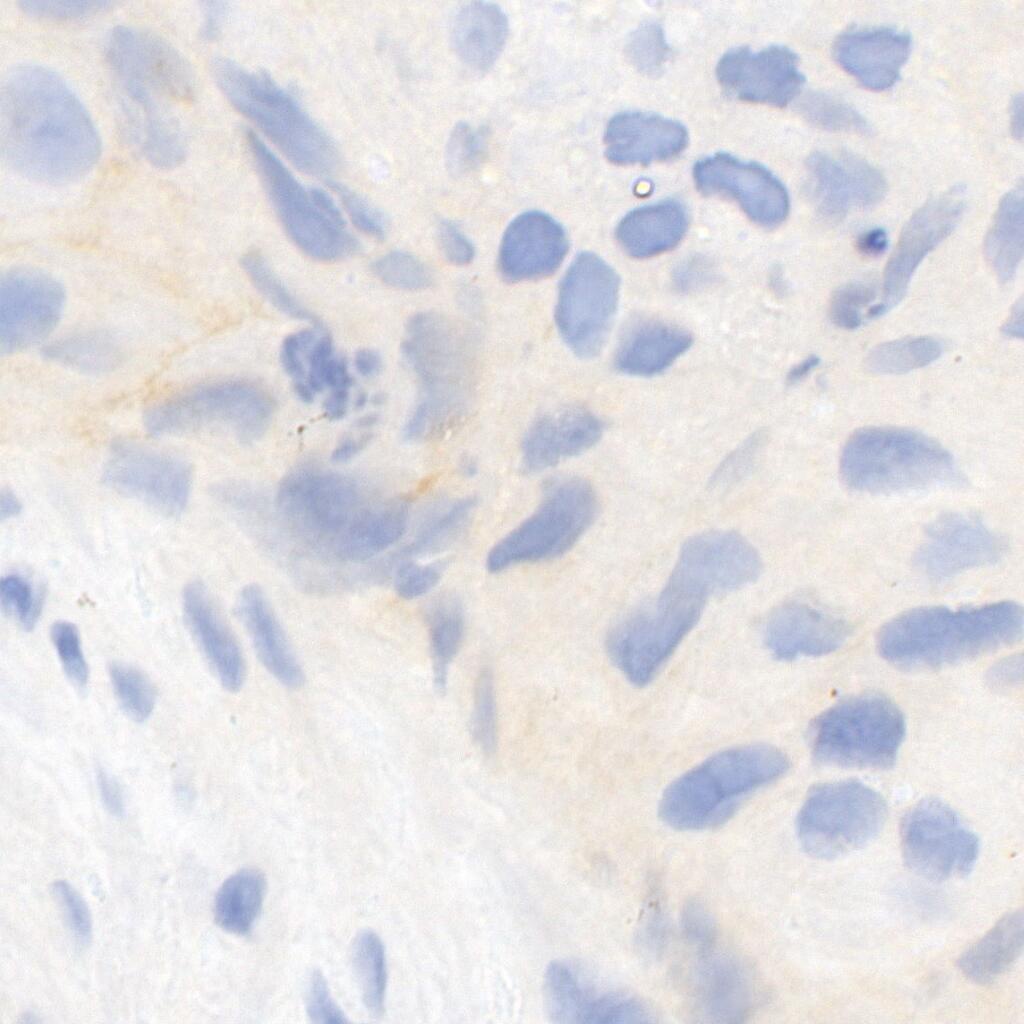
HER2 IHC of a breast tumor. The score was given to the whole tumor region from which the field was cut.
Region's HER2 IHC score: 0, negative.